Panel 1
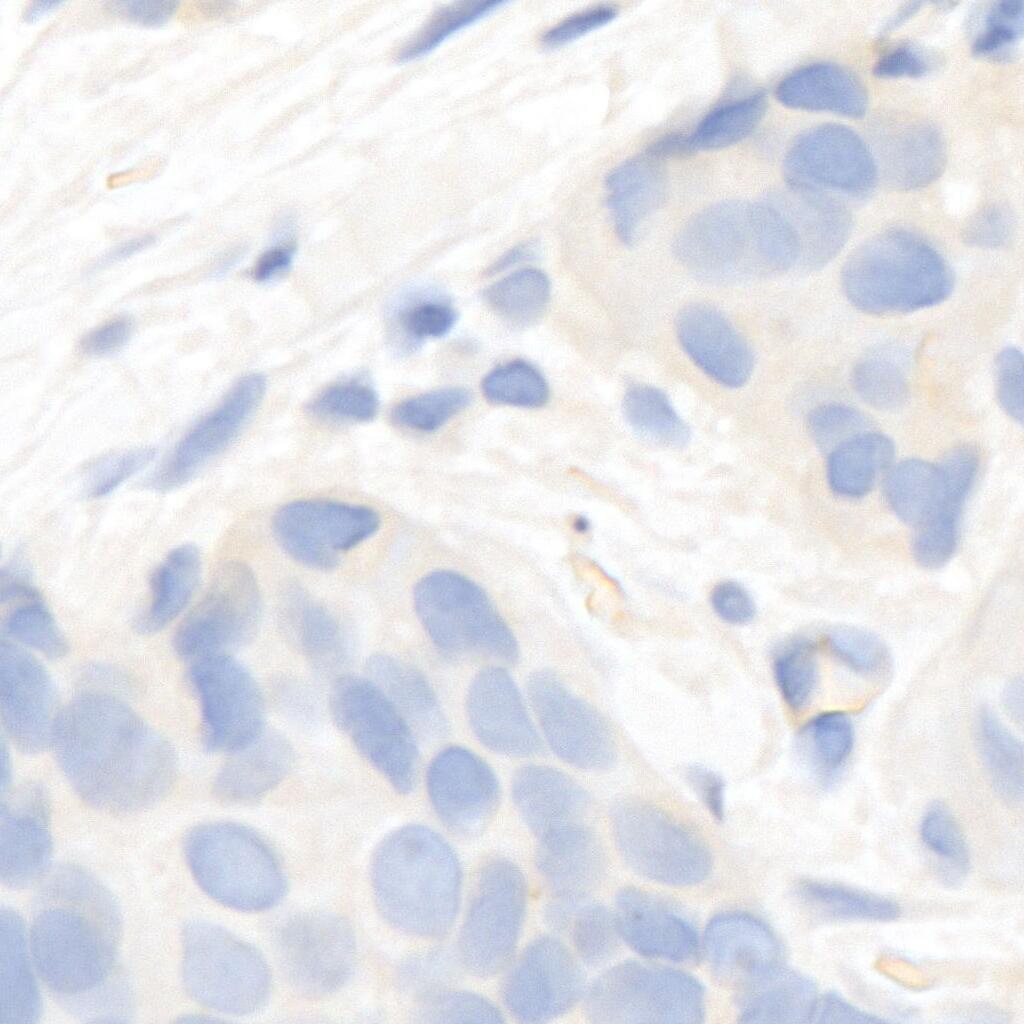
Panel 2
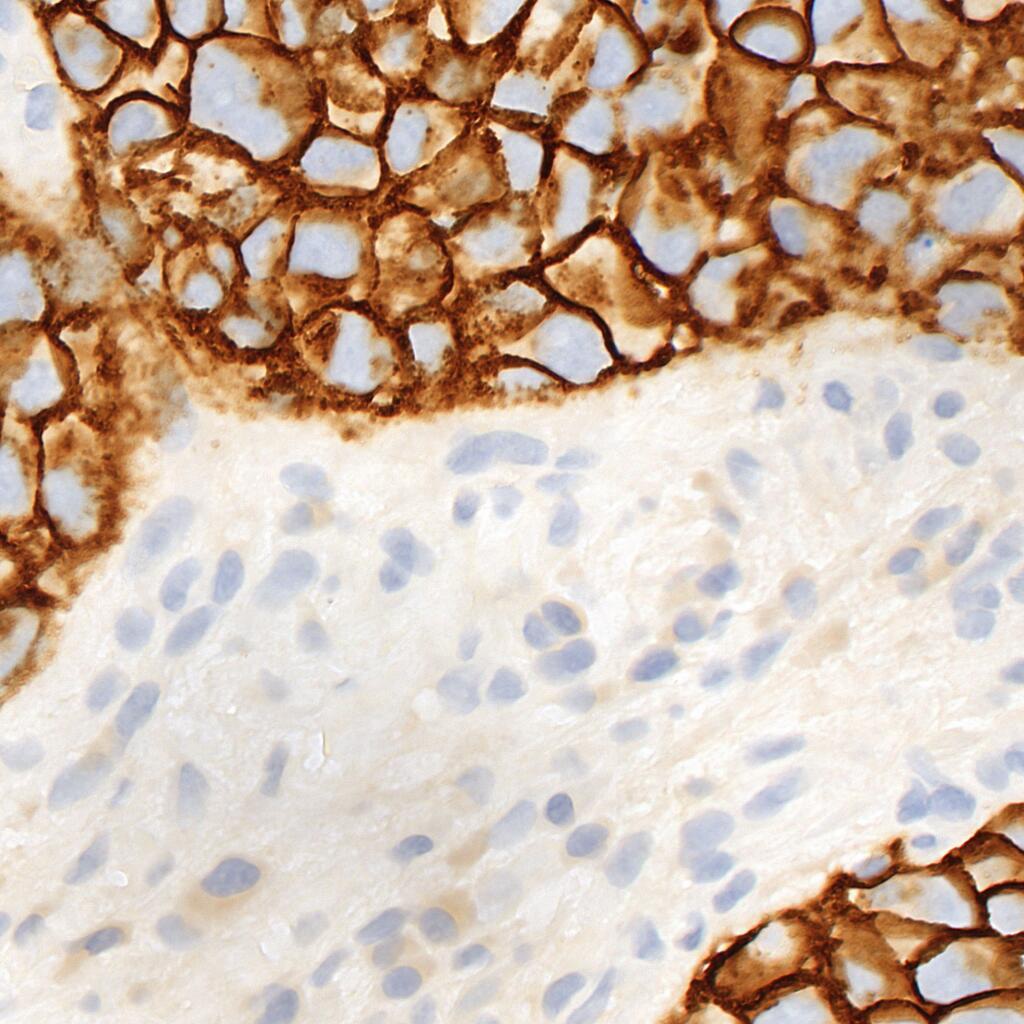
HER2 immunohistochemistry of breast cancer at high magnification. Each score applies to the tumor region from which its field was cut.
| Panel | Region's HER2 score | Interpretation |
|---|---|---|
| 1 | 0 | negative |
| 2 | 3+ | positive |